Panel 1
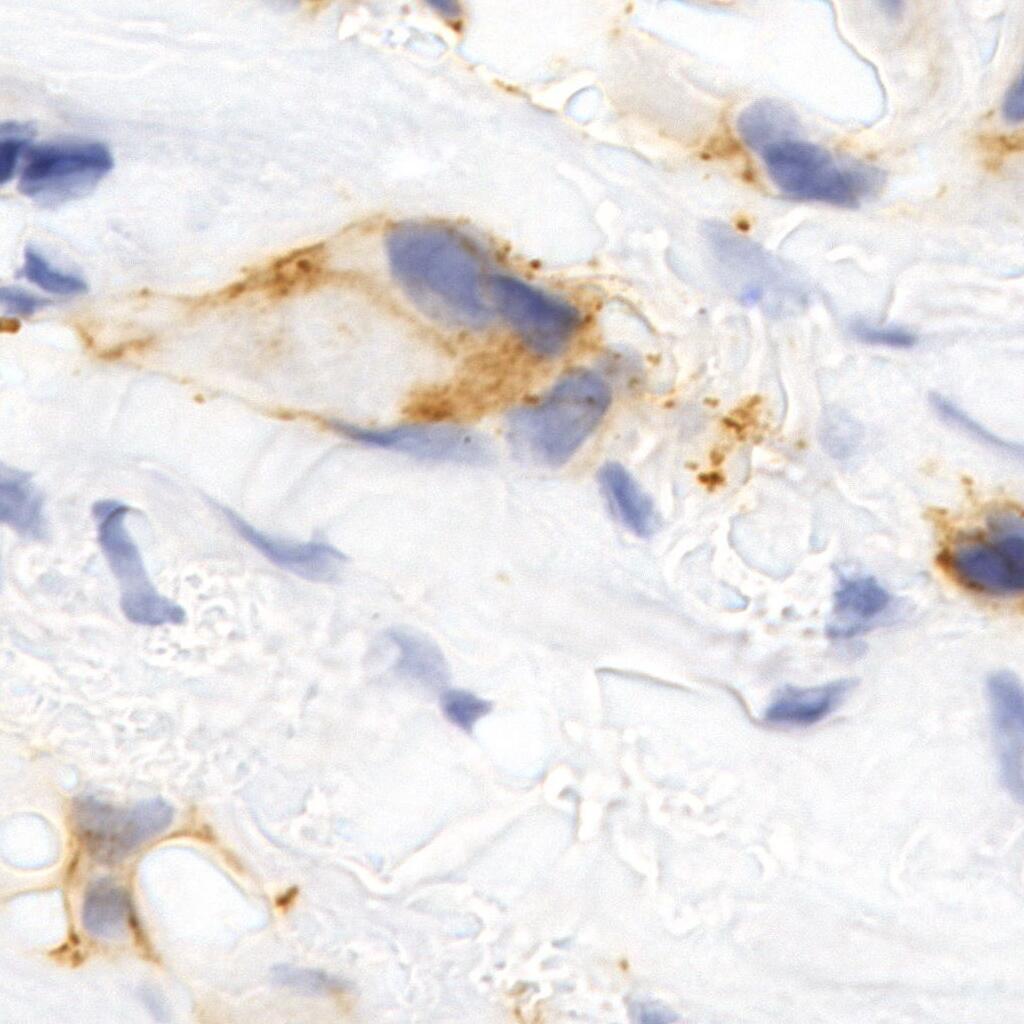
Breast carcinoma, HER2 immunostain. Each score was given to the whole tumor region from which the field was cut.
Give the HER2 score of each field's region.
Region's HER2 IHC score: 1+, negative.
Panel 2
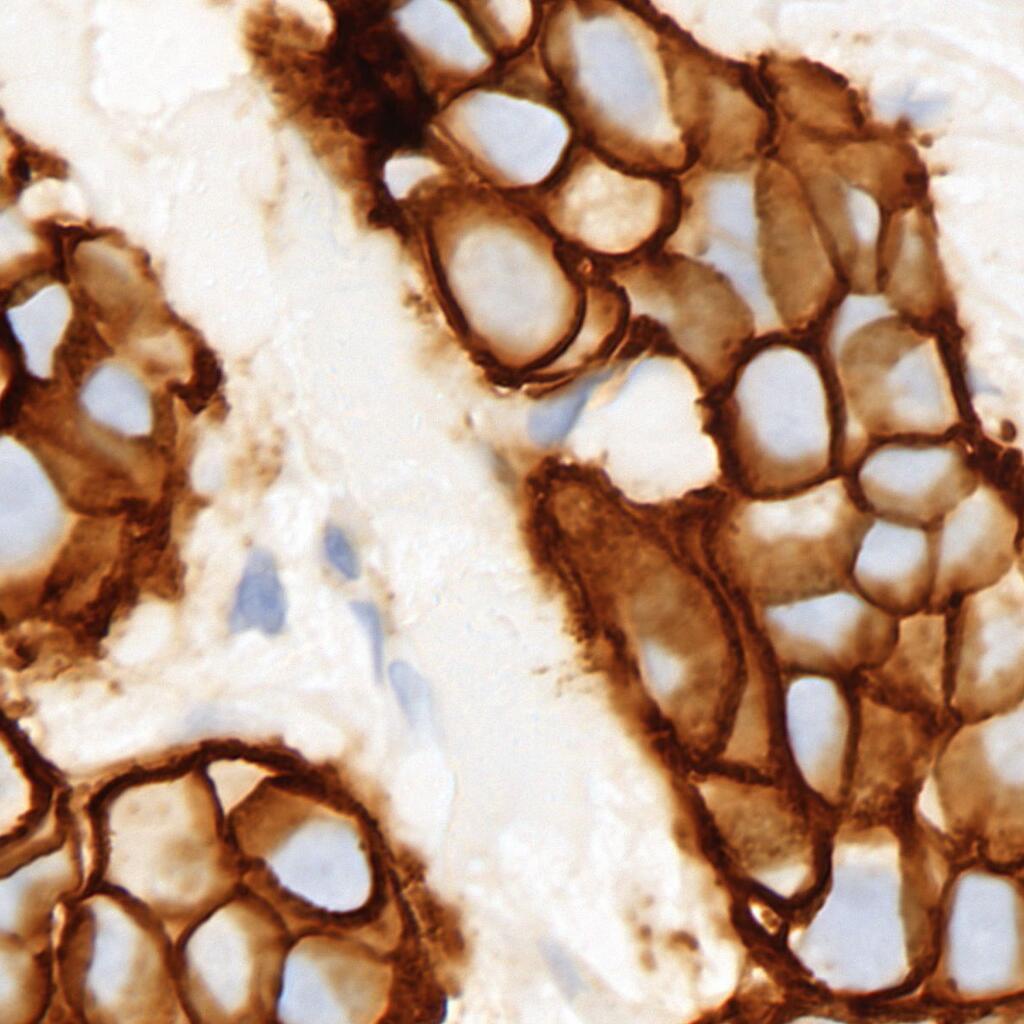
Region's HER2 IHC score: 3+, positive. This score means intense, complete circumferential membrane staining in over 10% of tumor cells.
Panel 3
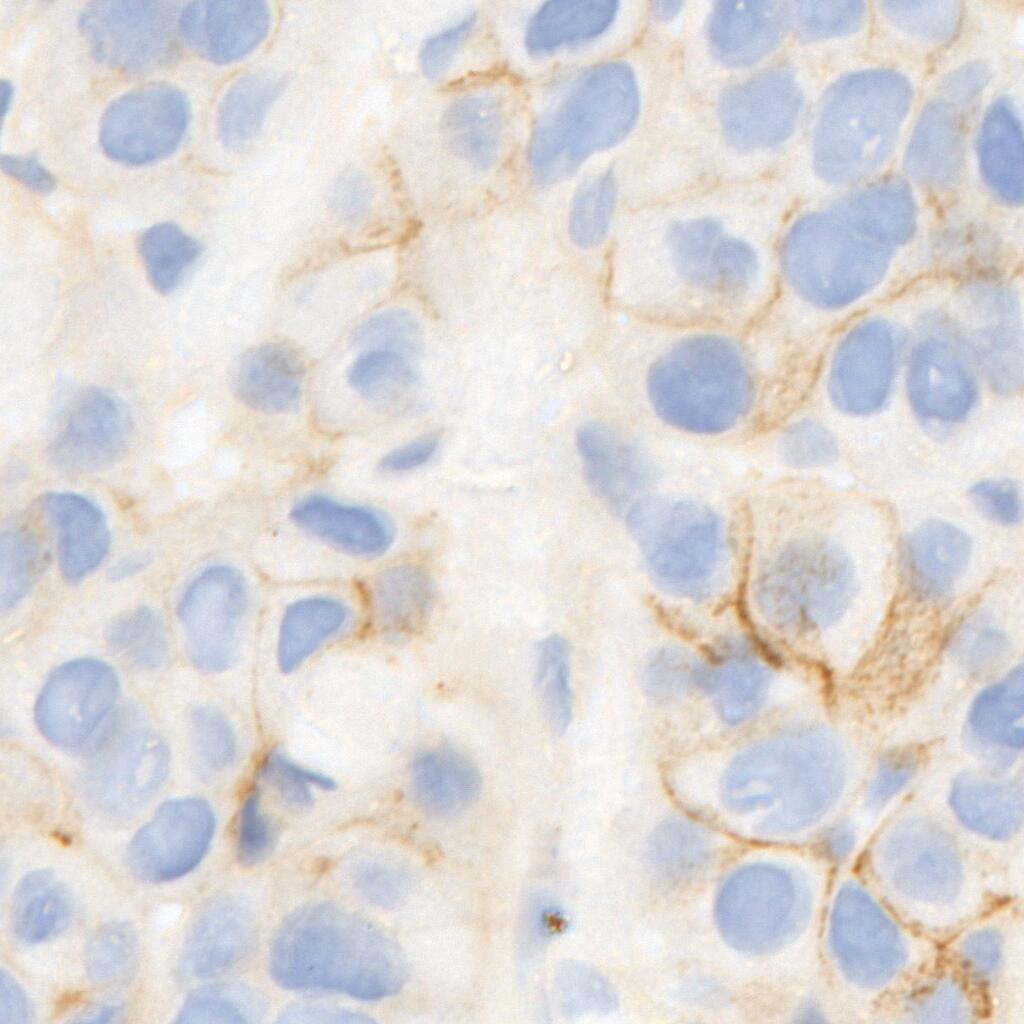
Region's HER2 IHC score: 1+, negative.